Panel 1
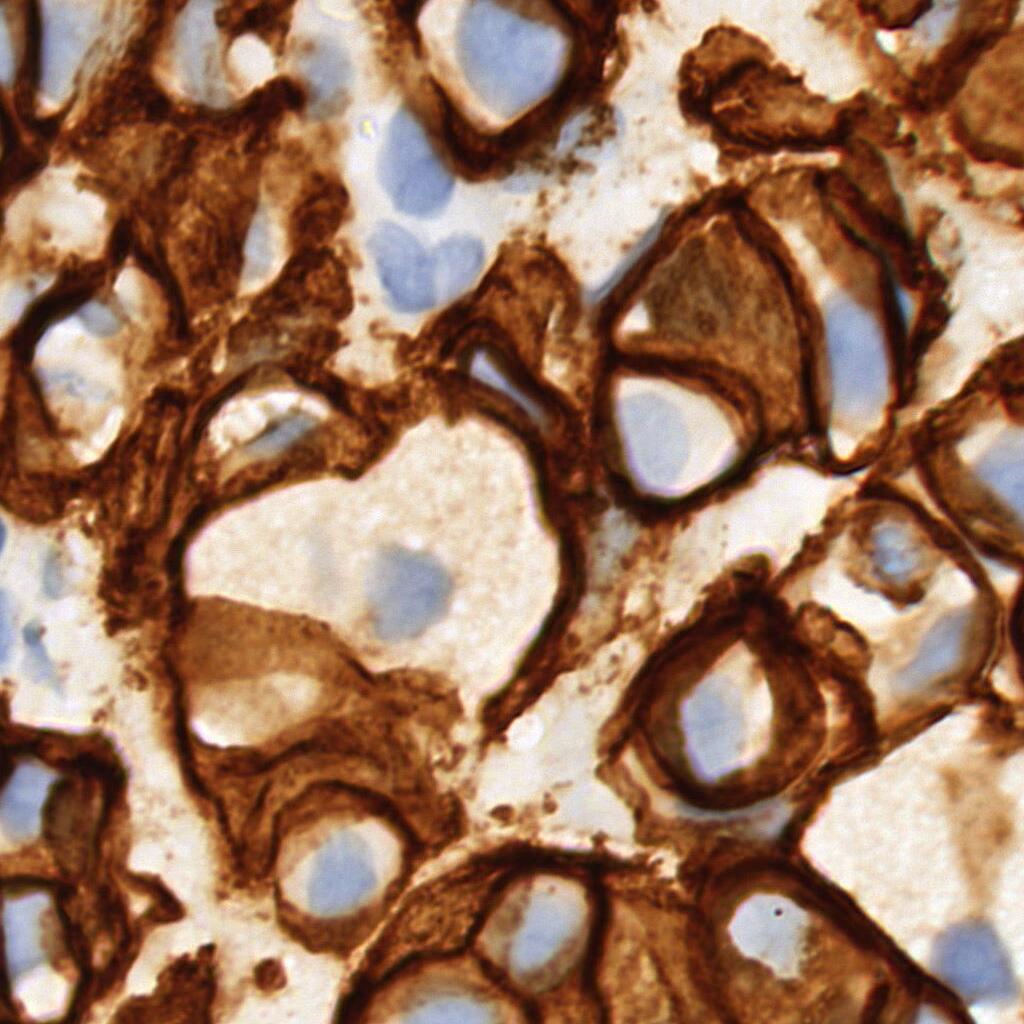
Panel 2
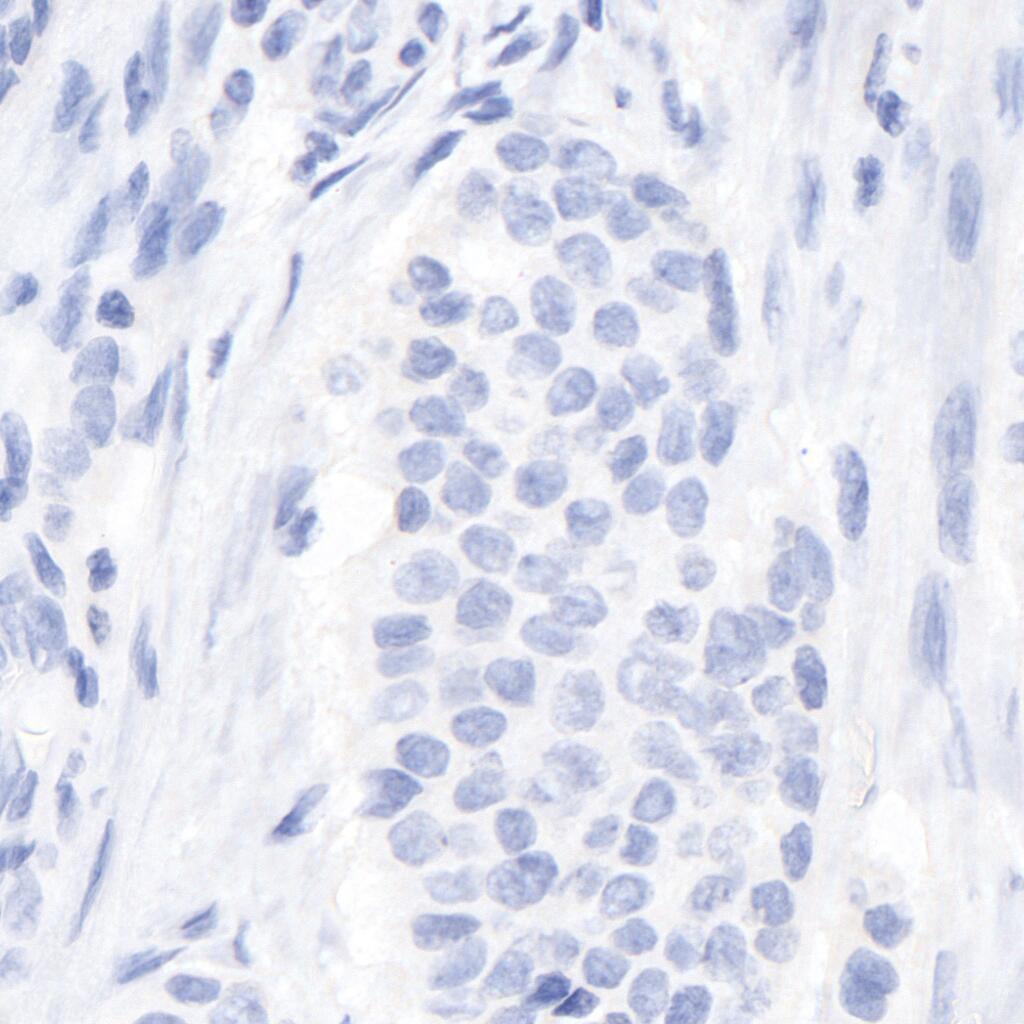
HER2 IHC of a breast tumor.
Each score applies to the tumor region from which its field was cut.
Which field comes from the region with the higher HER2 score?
The region of Panel 1 (3+) scores higher than the region of Panel 2 (0).
Panel 1: positive.
Panel 2: negative.